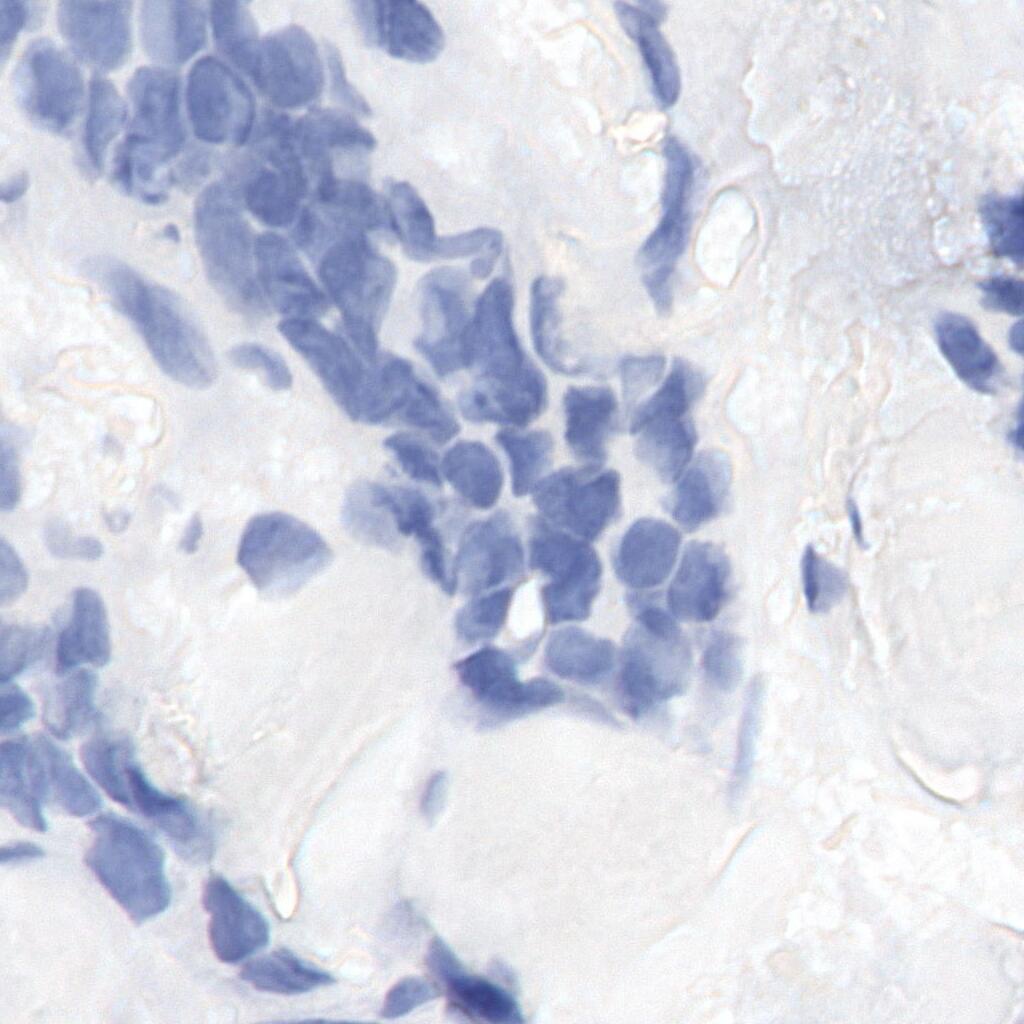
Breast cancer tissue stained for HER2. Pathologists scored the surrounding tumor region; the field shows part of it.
IHC score of the tumor region: 0
Interpretation: negative